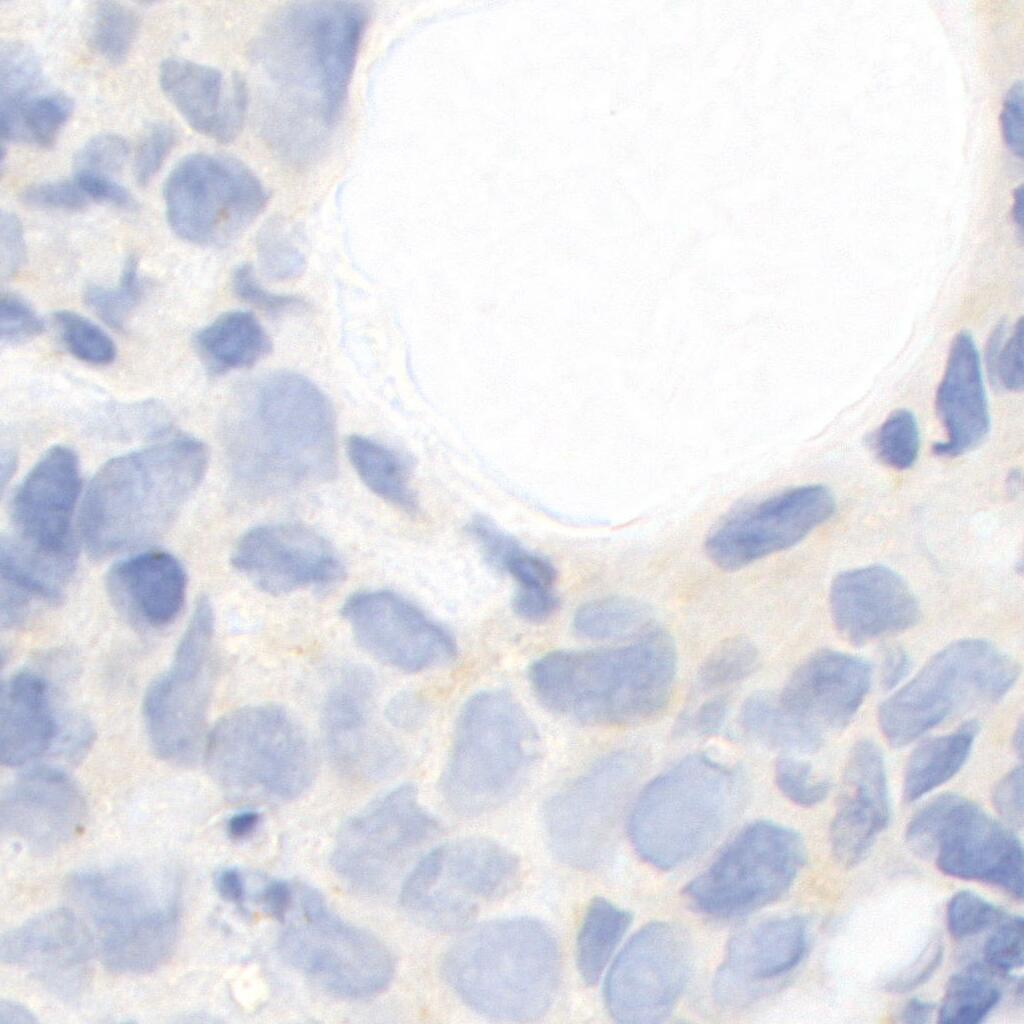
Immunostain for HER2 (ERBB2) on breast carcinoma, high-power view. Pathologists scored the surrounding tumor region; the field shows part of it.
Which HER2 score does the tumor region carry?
IHC score of the tumor region: 0 (negative).